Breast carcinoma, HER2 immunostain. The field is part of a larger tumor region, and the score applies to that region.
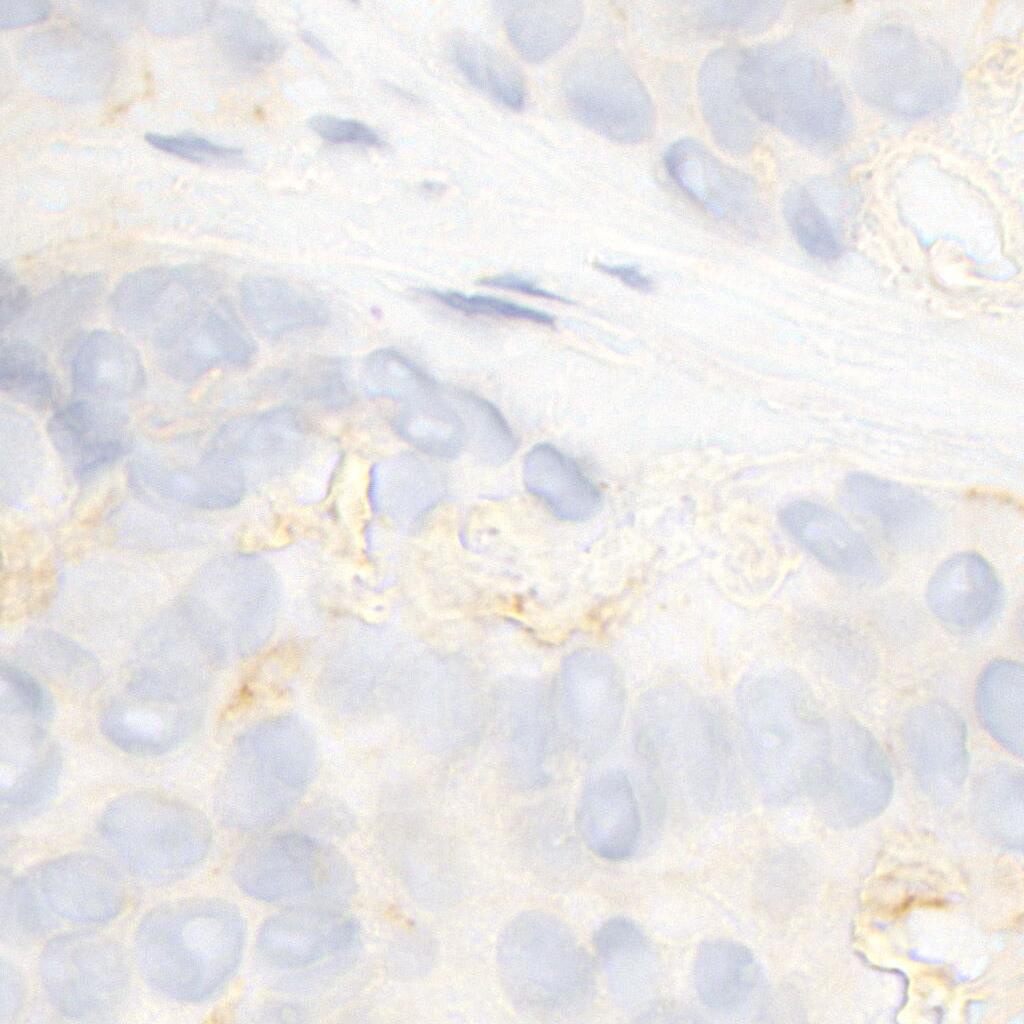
Region's HER2 IHC score: 0, negative.